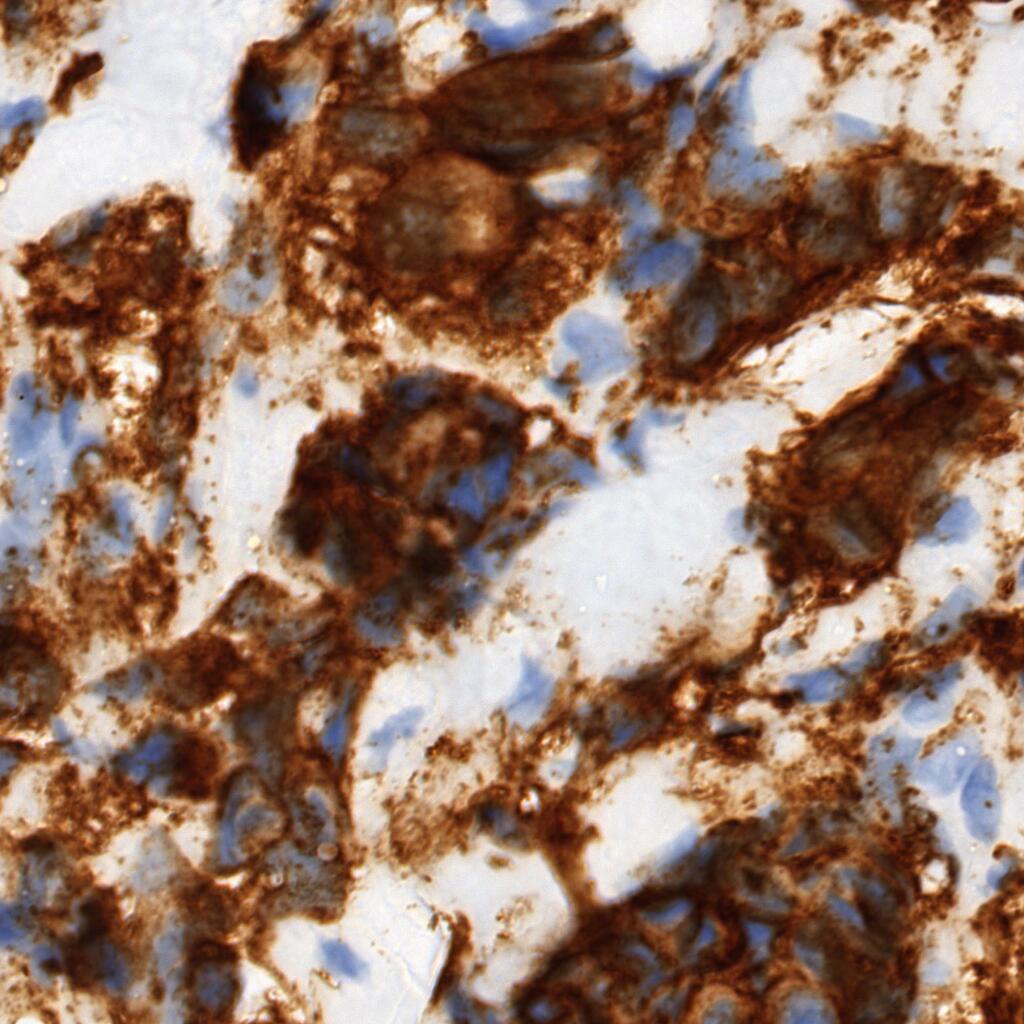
Immunostain for HER2 (ERBB2) on breast carcinoma, high-power view.
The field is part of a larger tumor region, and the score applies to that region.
IHC score of the tumor region: 3+ (positive).